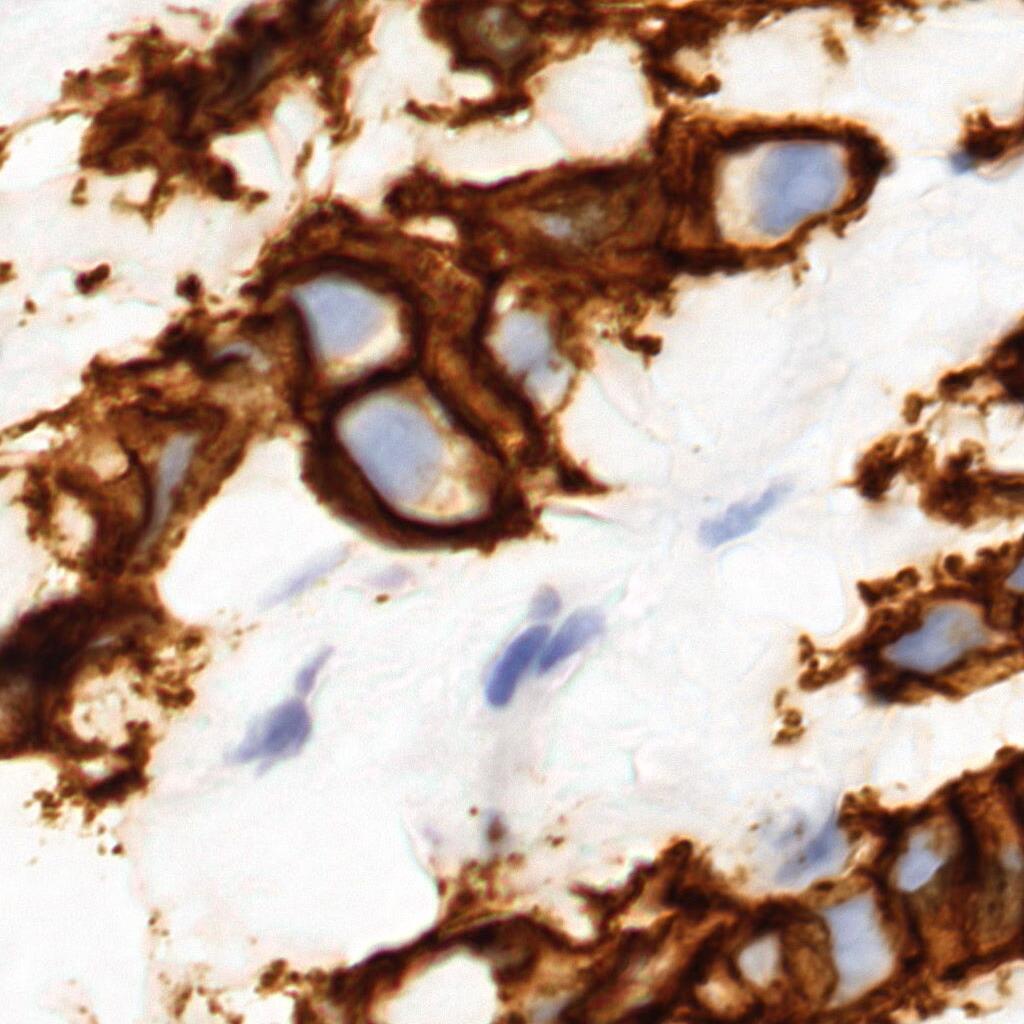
HER2 immunohistochemistry of breast cancer at high magnification.
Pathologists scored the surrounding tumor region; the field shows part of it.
IHC score of the tumor region: 3+, positive. This score means strong, complete circumferential membrane staining in more than 10% of tumor cells.